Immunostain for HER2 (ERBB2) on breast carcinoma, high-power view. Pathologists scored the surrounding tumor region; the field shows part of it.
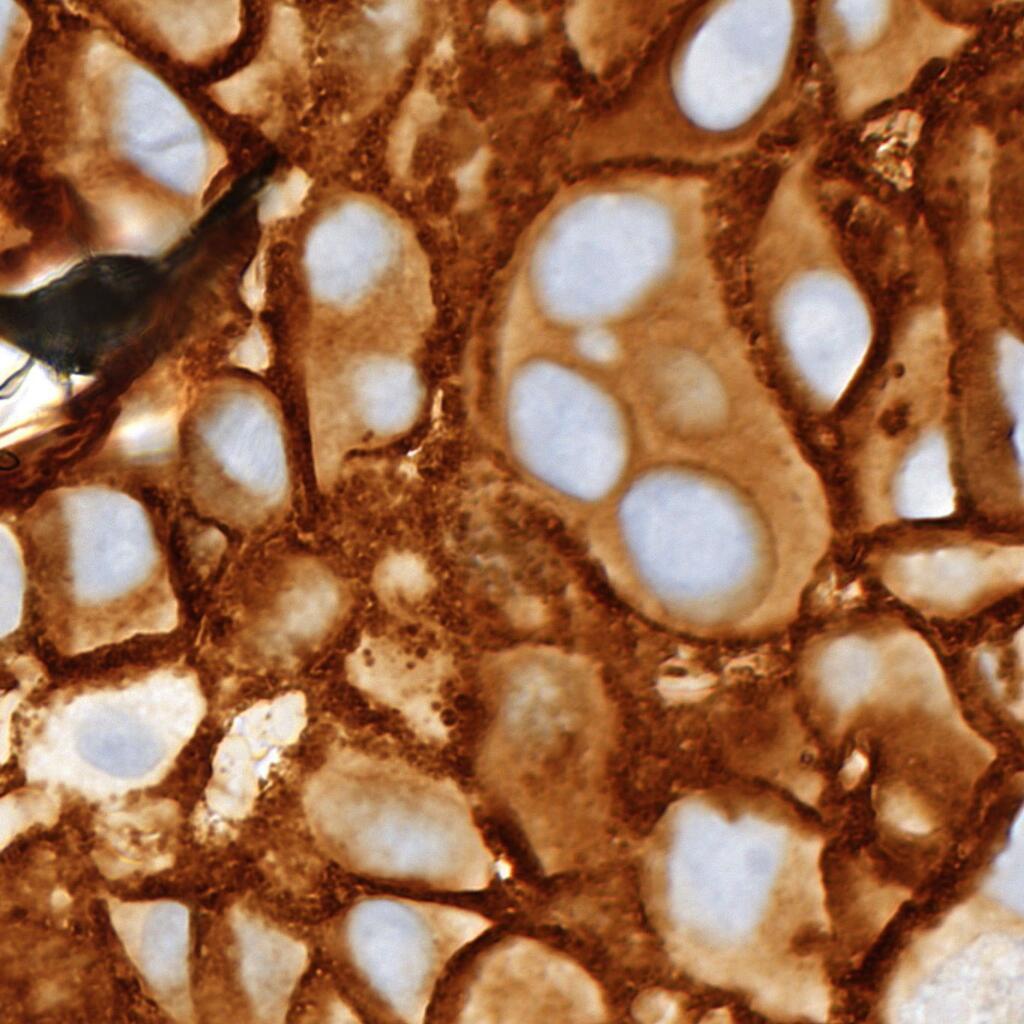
The region scores 3+, a score defined as strong, complete circumferential membrane staining in more than 10% of tumor cells. The result is positive.